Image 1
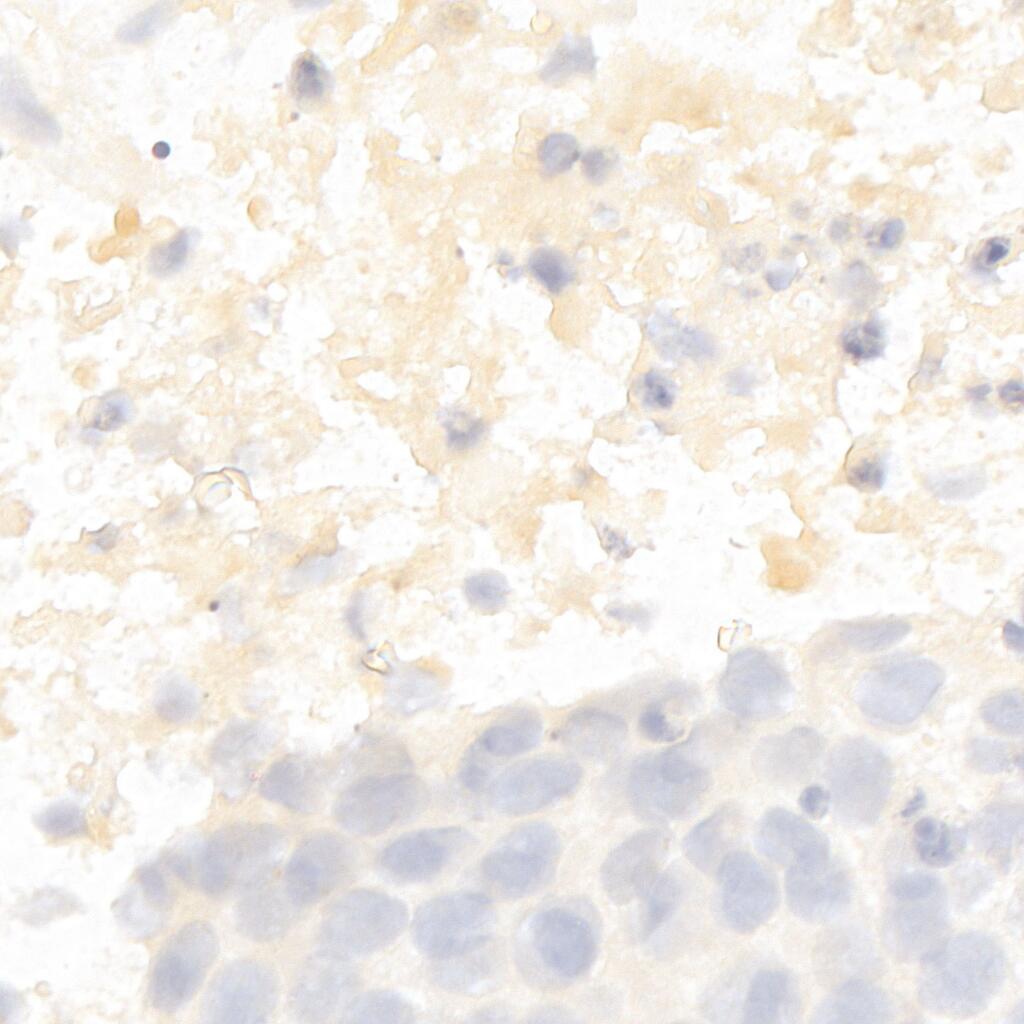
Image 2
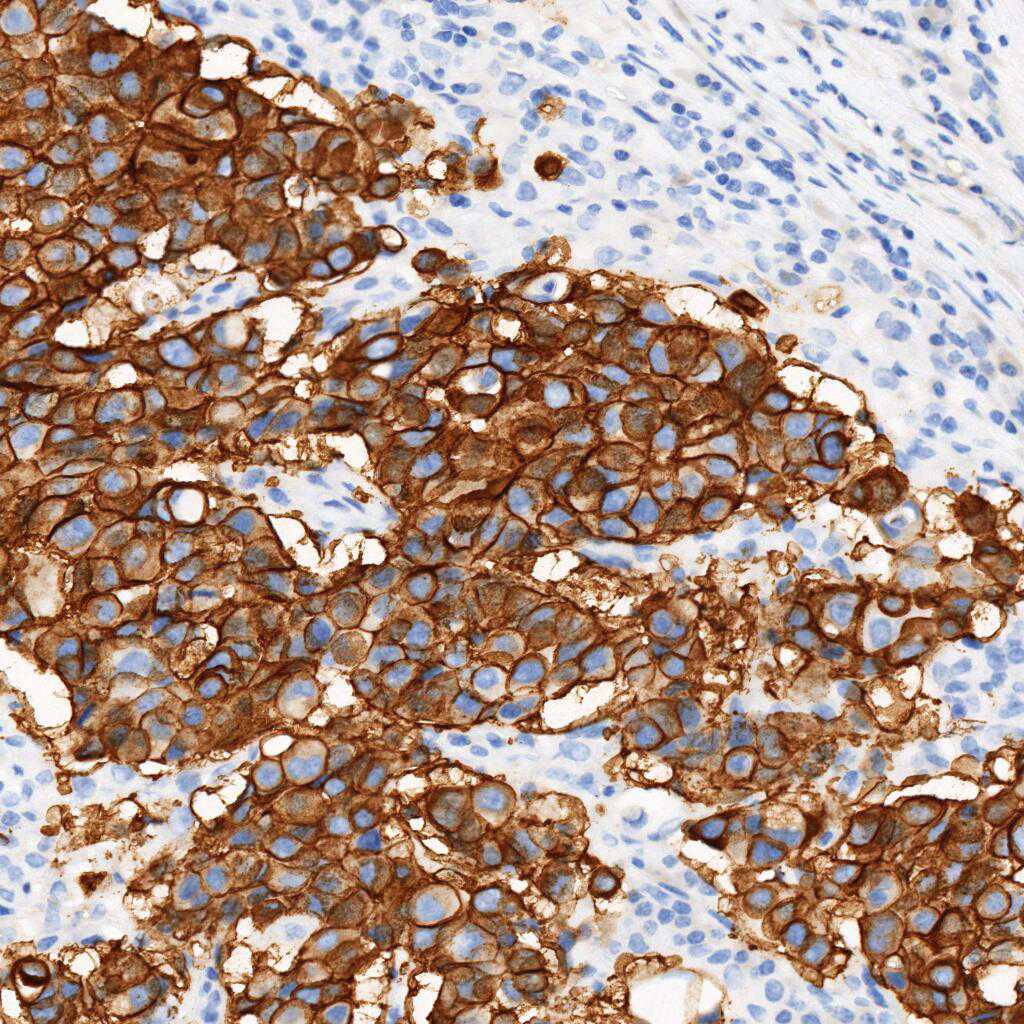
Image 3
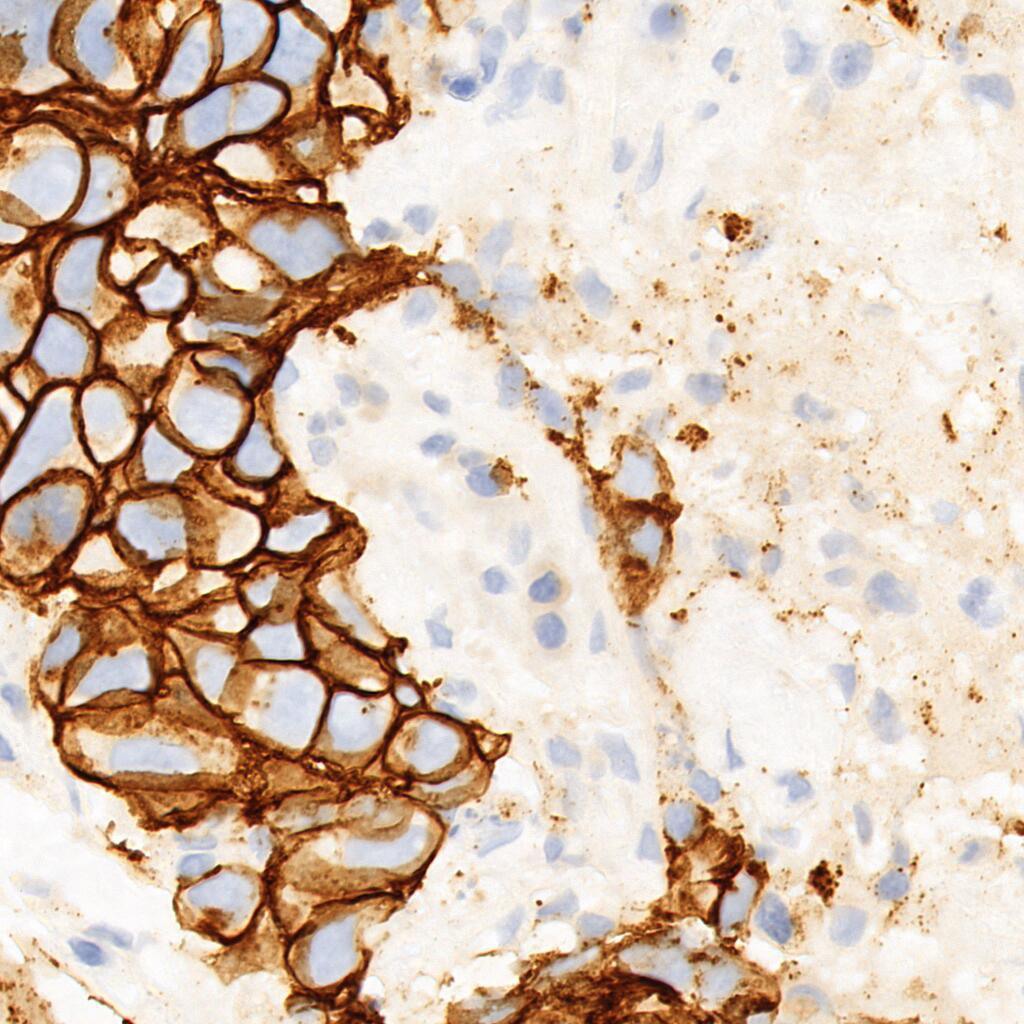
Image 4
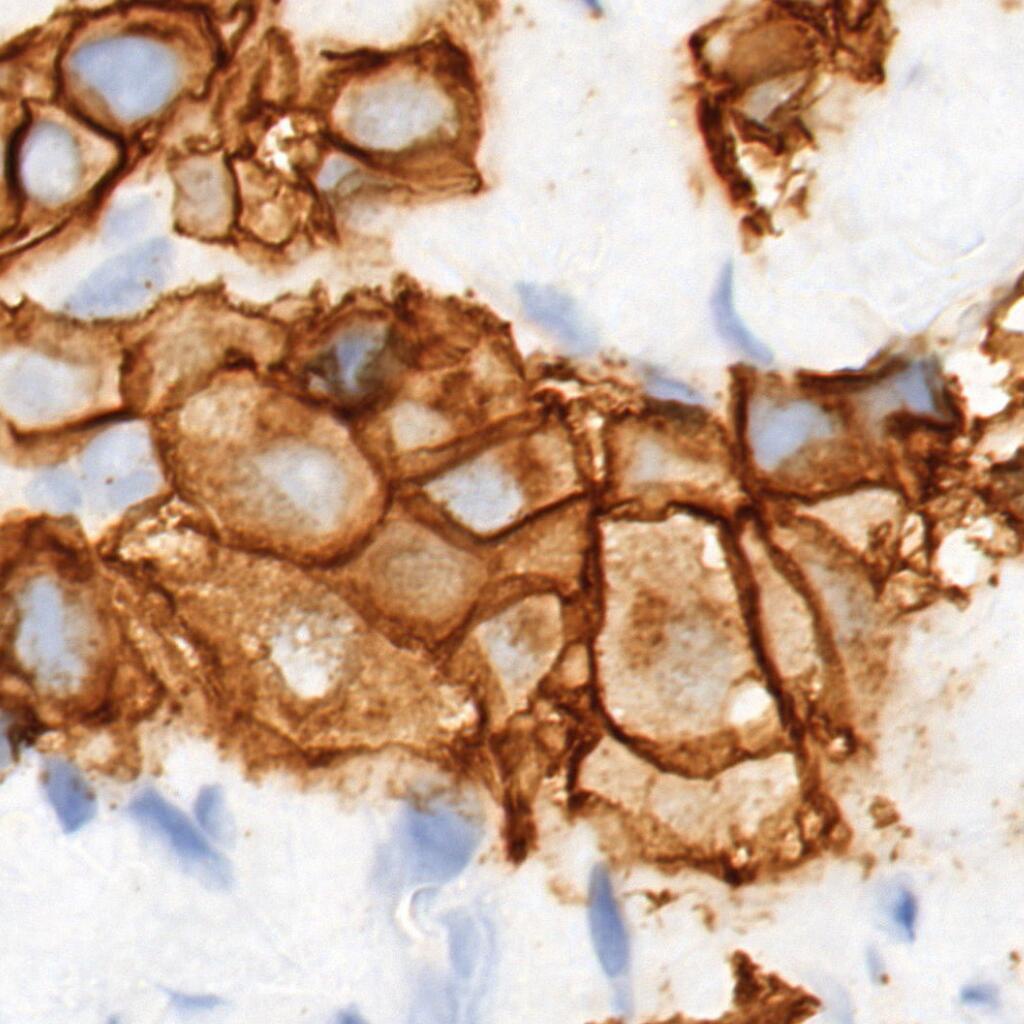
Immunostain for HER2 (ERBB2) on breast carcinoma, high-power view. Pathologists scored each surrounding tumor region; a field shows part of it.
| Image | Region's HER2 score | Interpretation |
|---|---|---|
| 1 | 0 | negative |
| 2 | 3+ | positive |
| 3 | 3+ | positive |
| 4 | 3+ | positive |